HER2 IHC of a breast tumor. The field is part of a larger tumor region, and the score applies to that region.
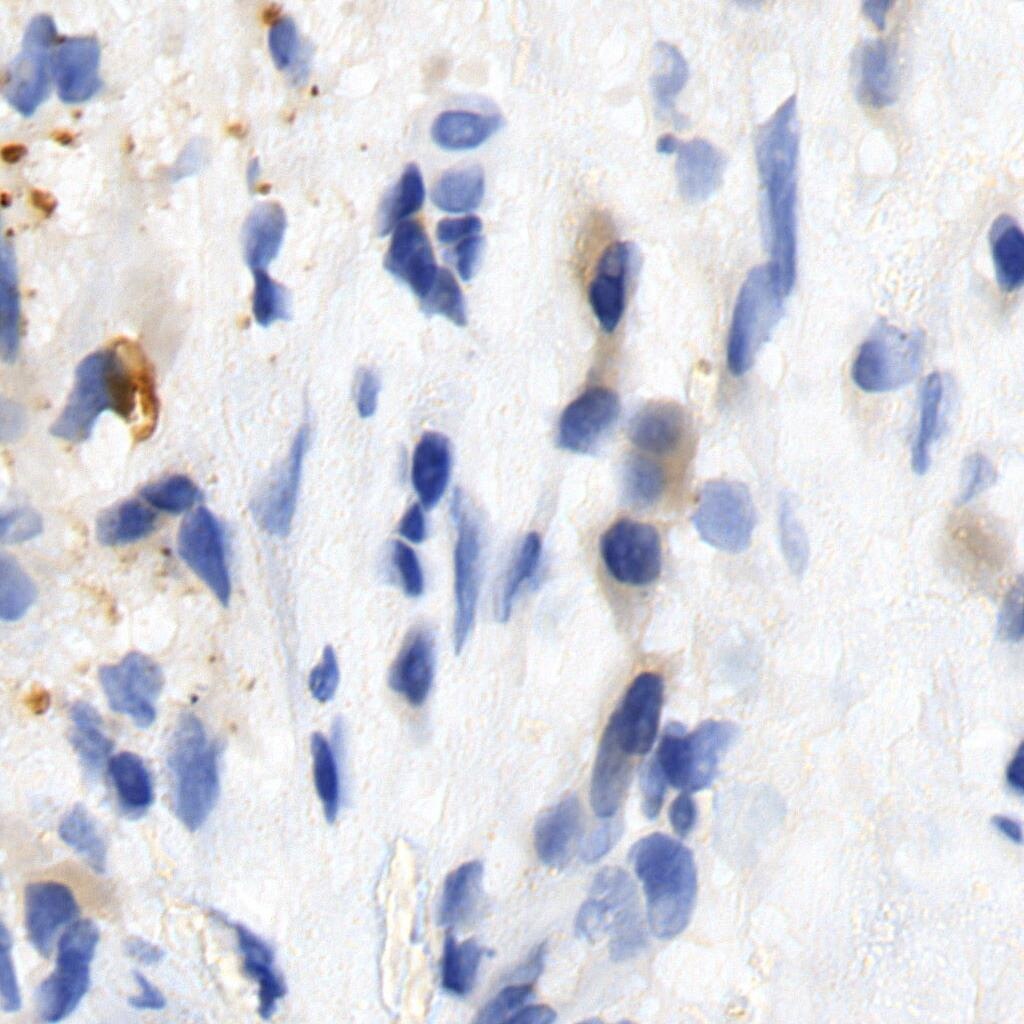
The region scores 0, which is negative.